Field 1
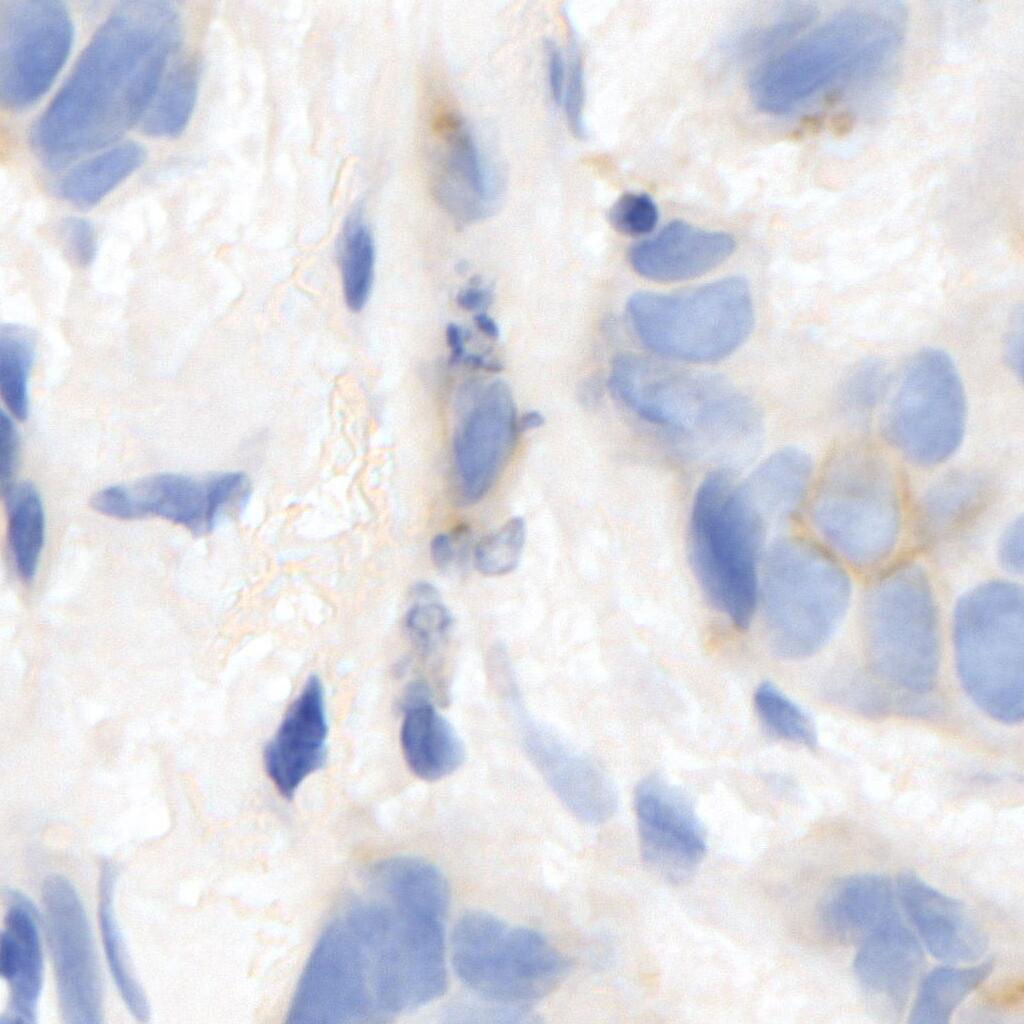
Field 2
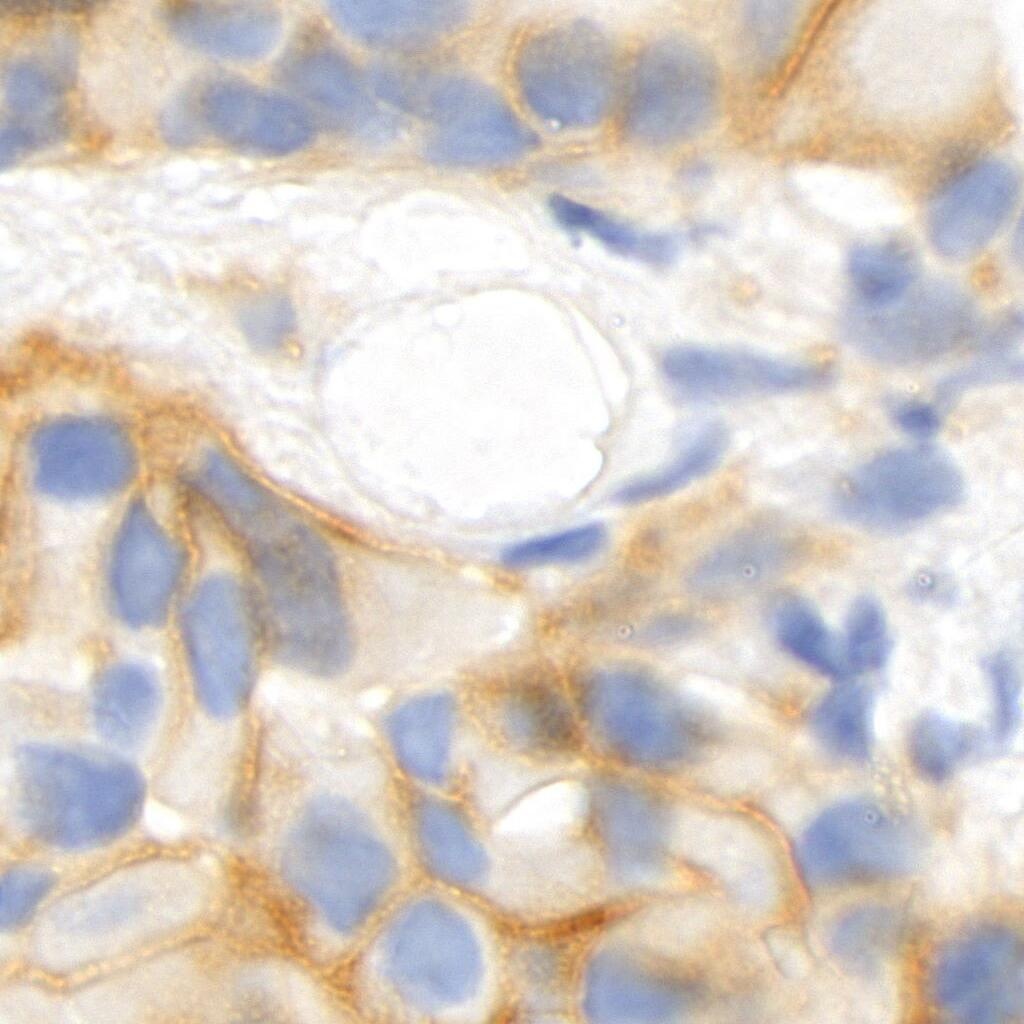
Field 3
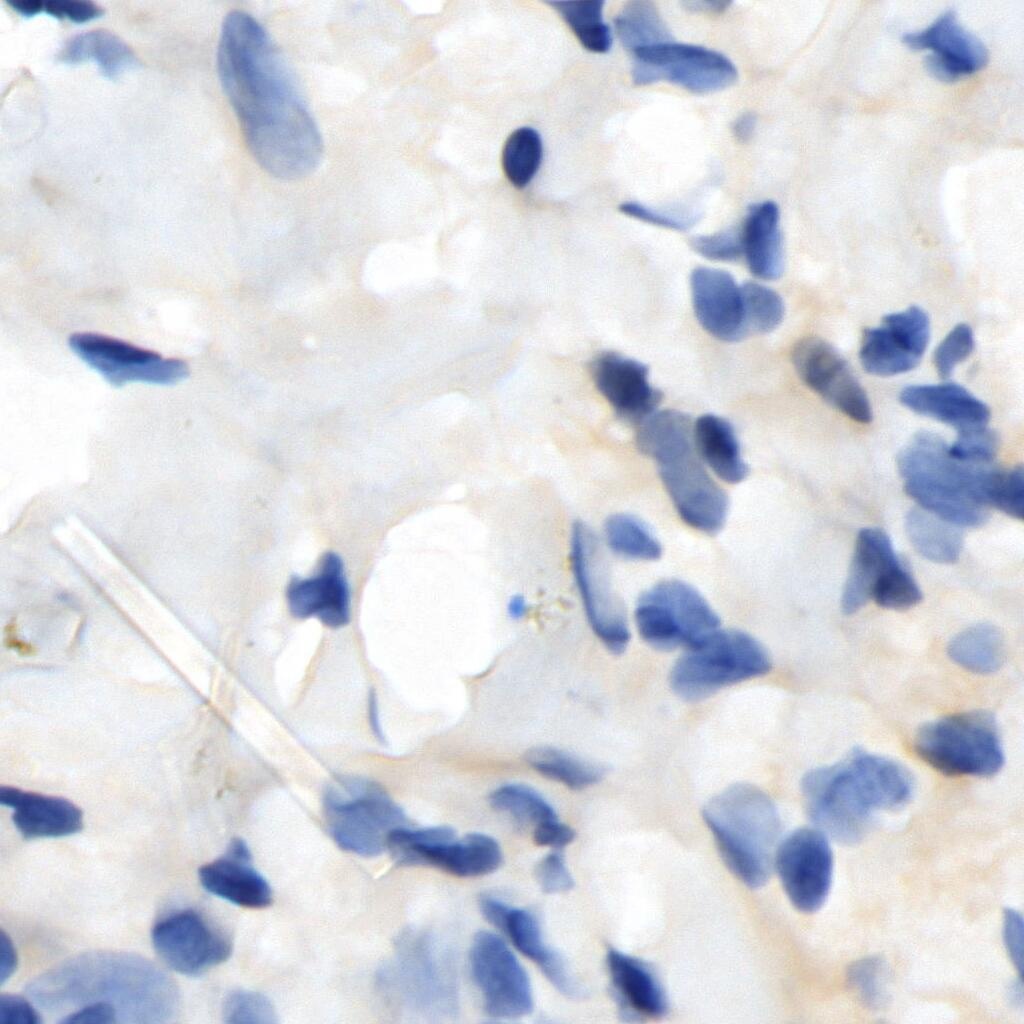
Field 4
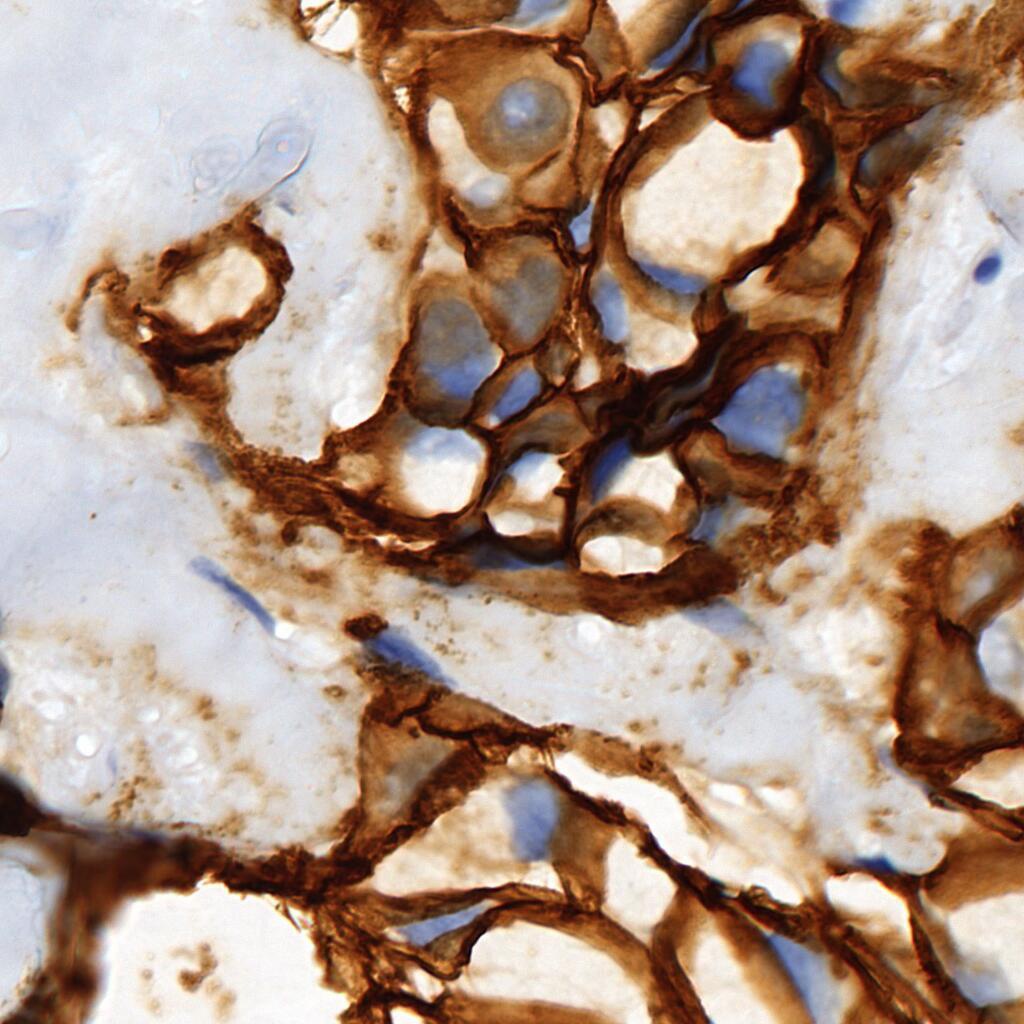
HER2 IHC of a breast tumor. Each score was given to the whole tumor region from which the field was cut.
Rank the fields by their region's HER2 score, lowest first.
Field 3 (0), Field 1 (1+), Field 2 (2+), Field 4 (3+).
Field 1: negative.
Field 2: equivocal.
Field 3: negative.
Field 4: positive.